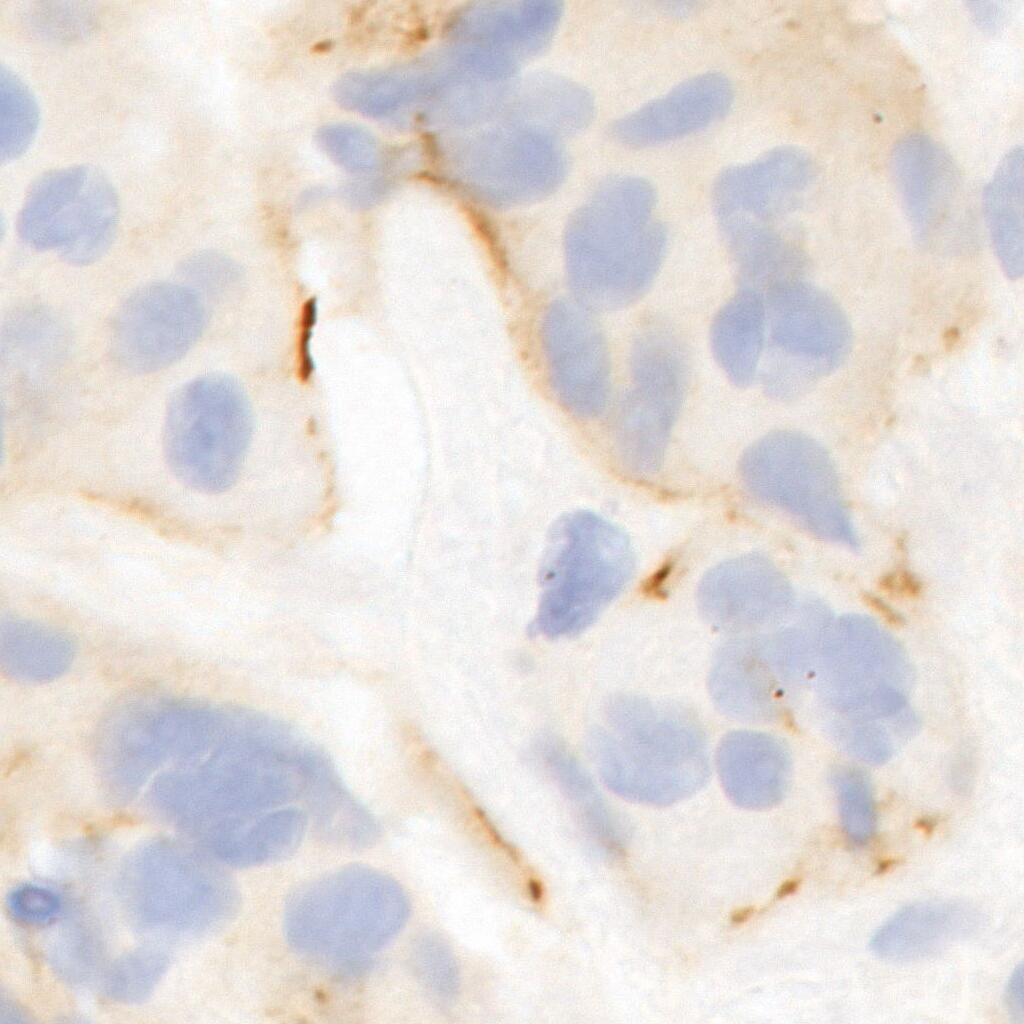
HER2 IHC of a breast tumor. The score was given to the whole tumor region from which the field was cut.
{"region_her2_ihc_score": "1+", "interpretation": "negative"}